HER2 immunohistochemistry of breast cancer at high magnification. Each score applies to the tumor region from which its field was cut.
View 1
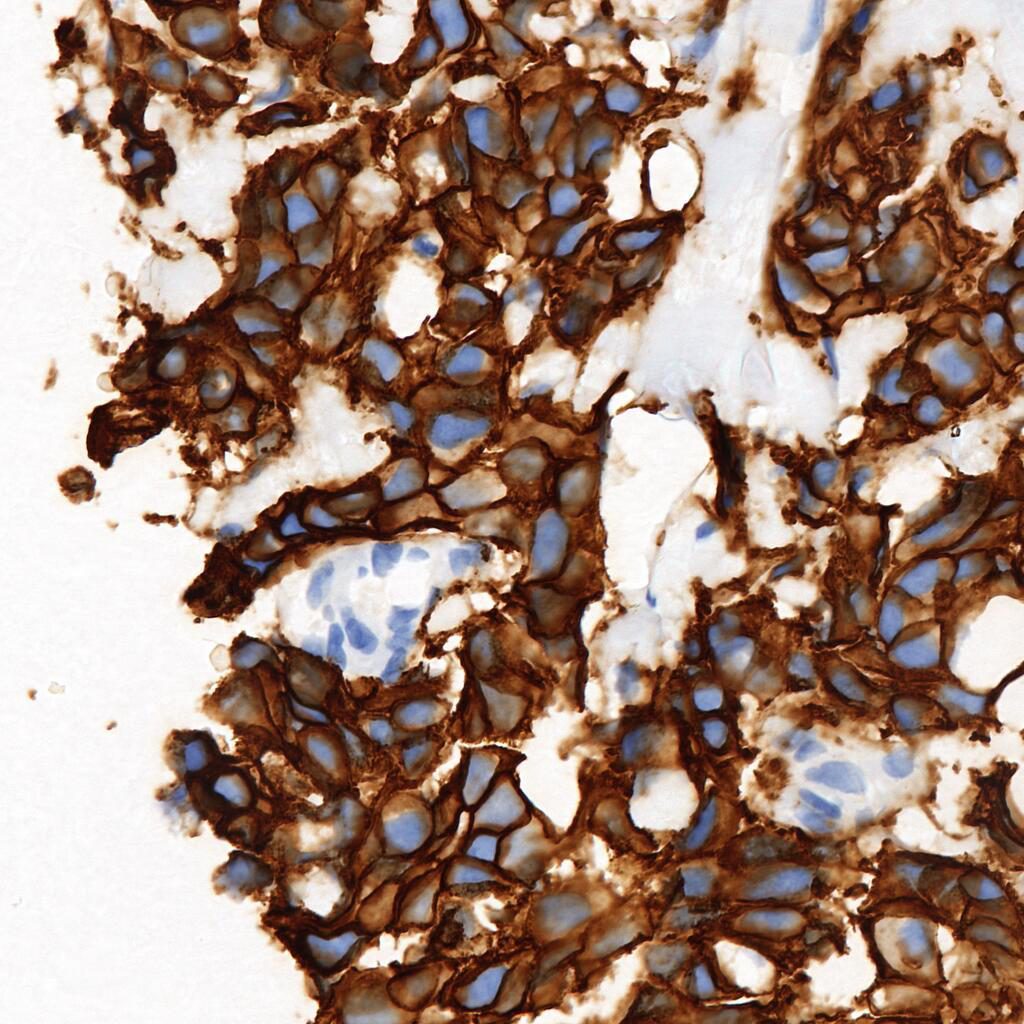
IHC score of the tumor region: 3+ (positive).
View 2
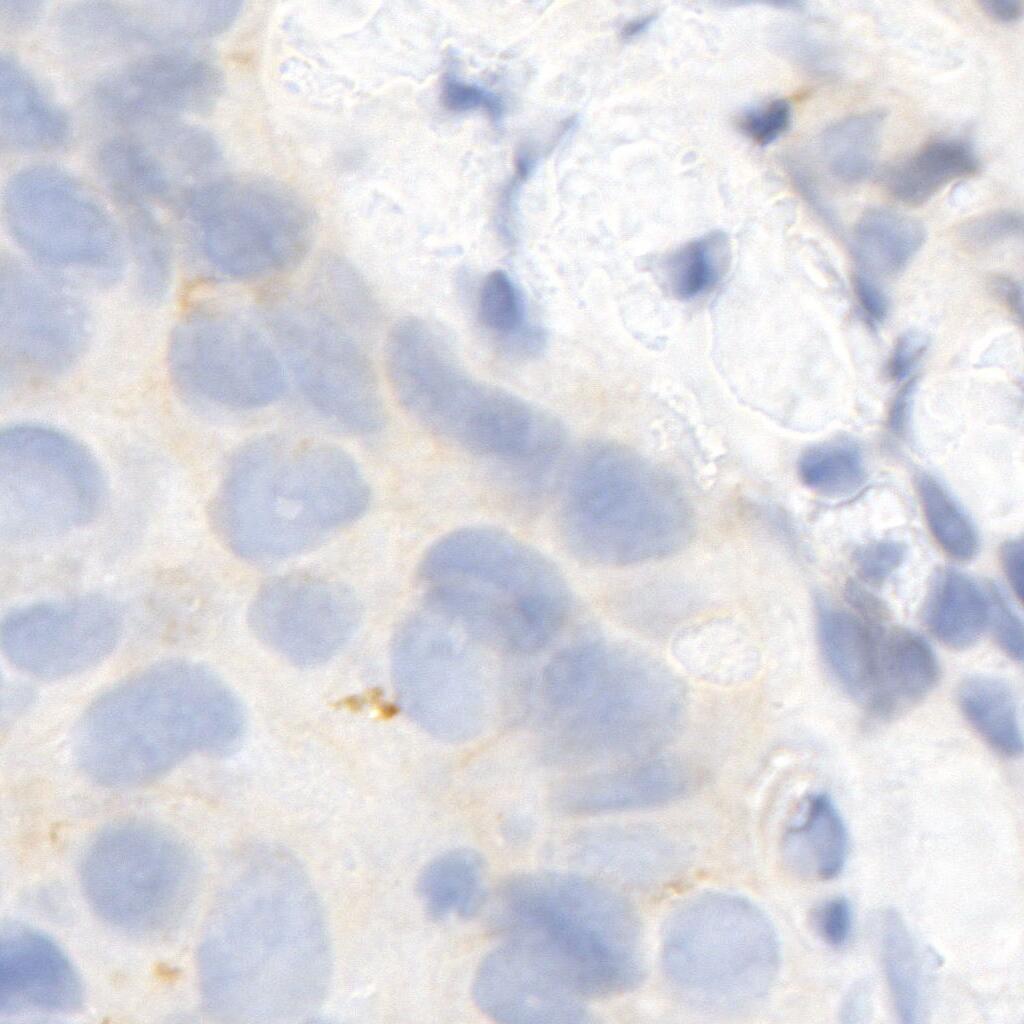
The region scores 0, which is negative.
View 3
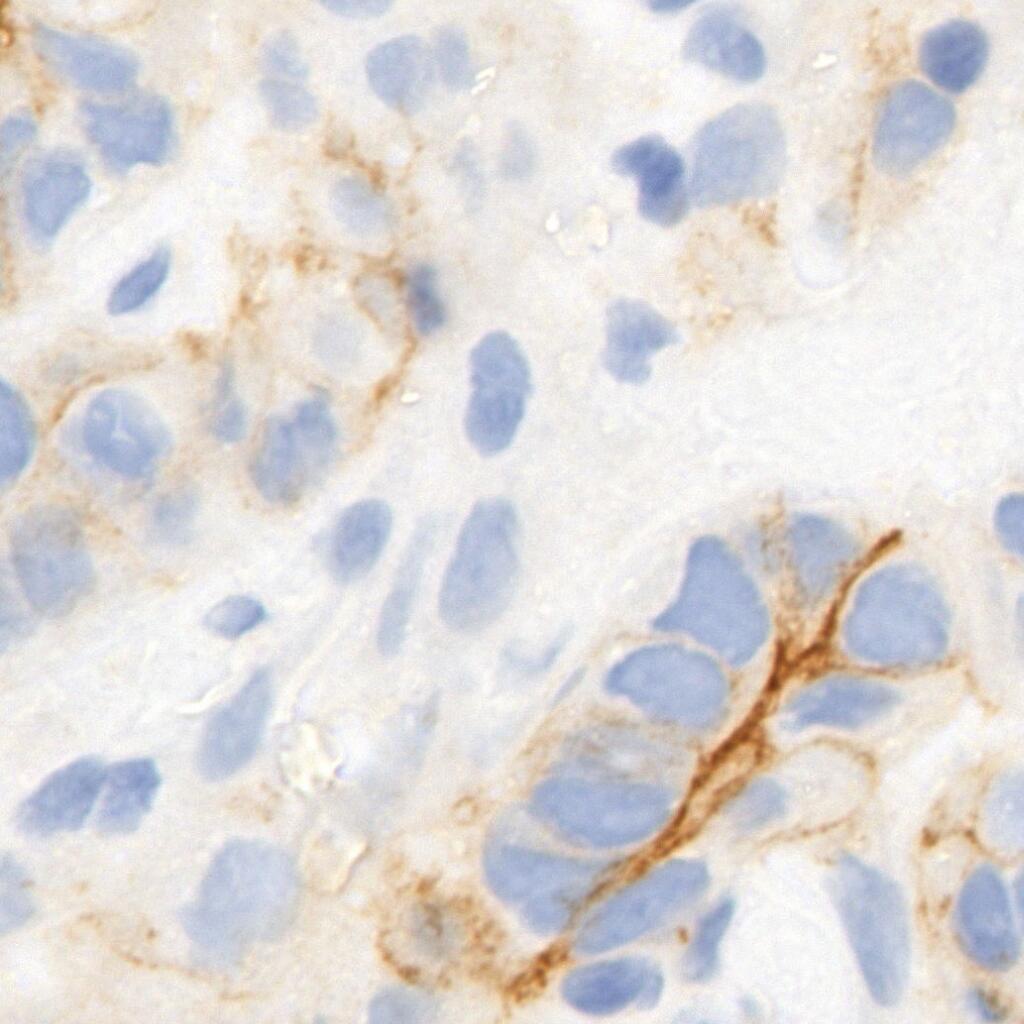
The region scores 1+, which is negative.
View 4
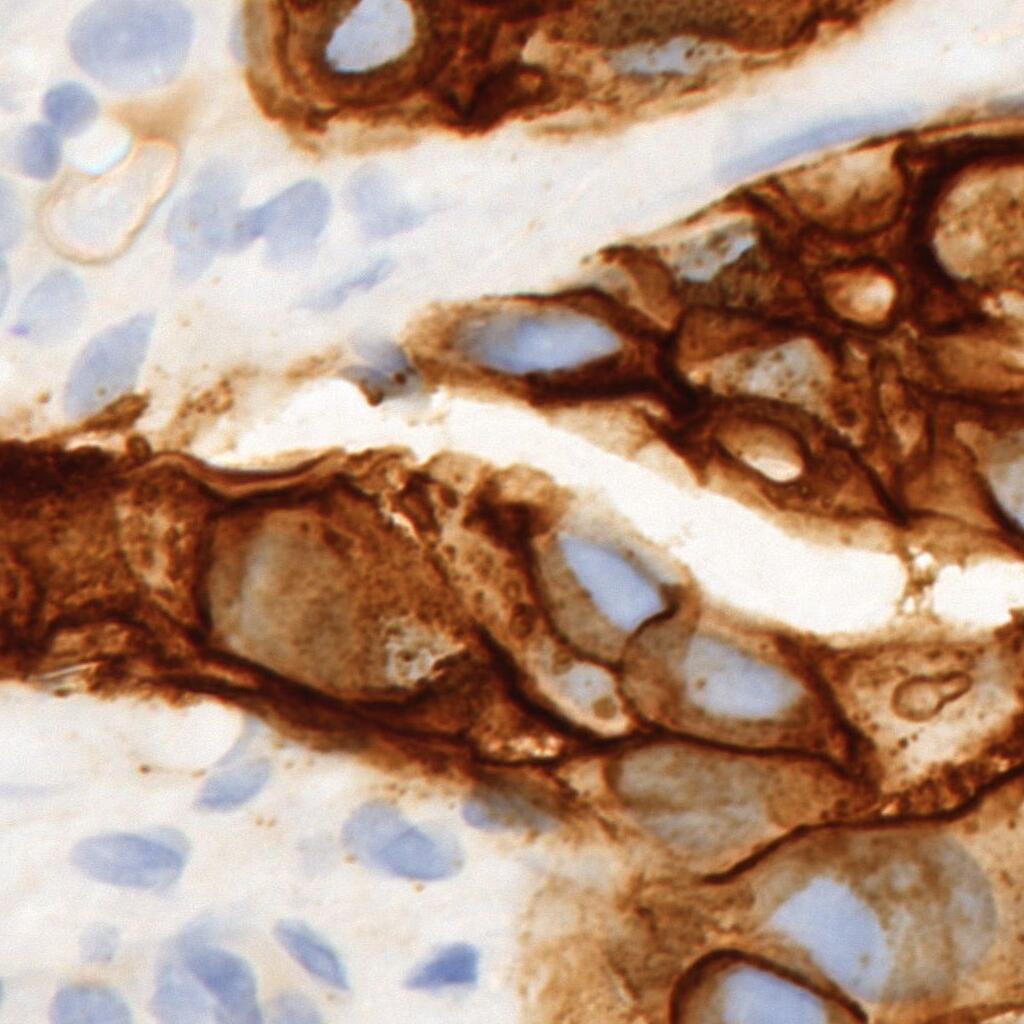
The region scores 3+, which is positive.